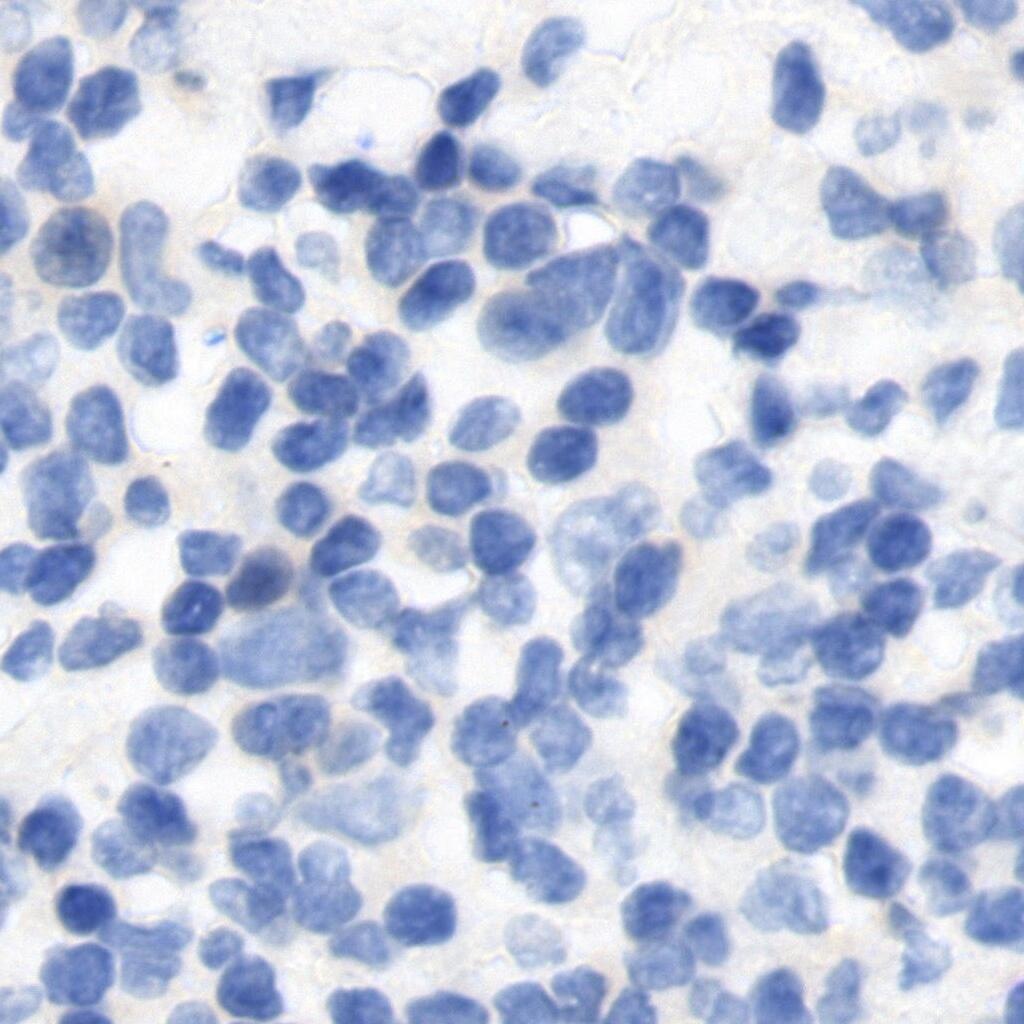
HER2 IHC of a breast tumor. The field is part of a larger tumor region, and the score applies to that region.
{"region_her2_ihc_score": "0", "interpretation": "negative"}